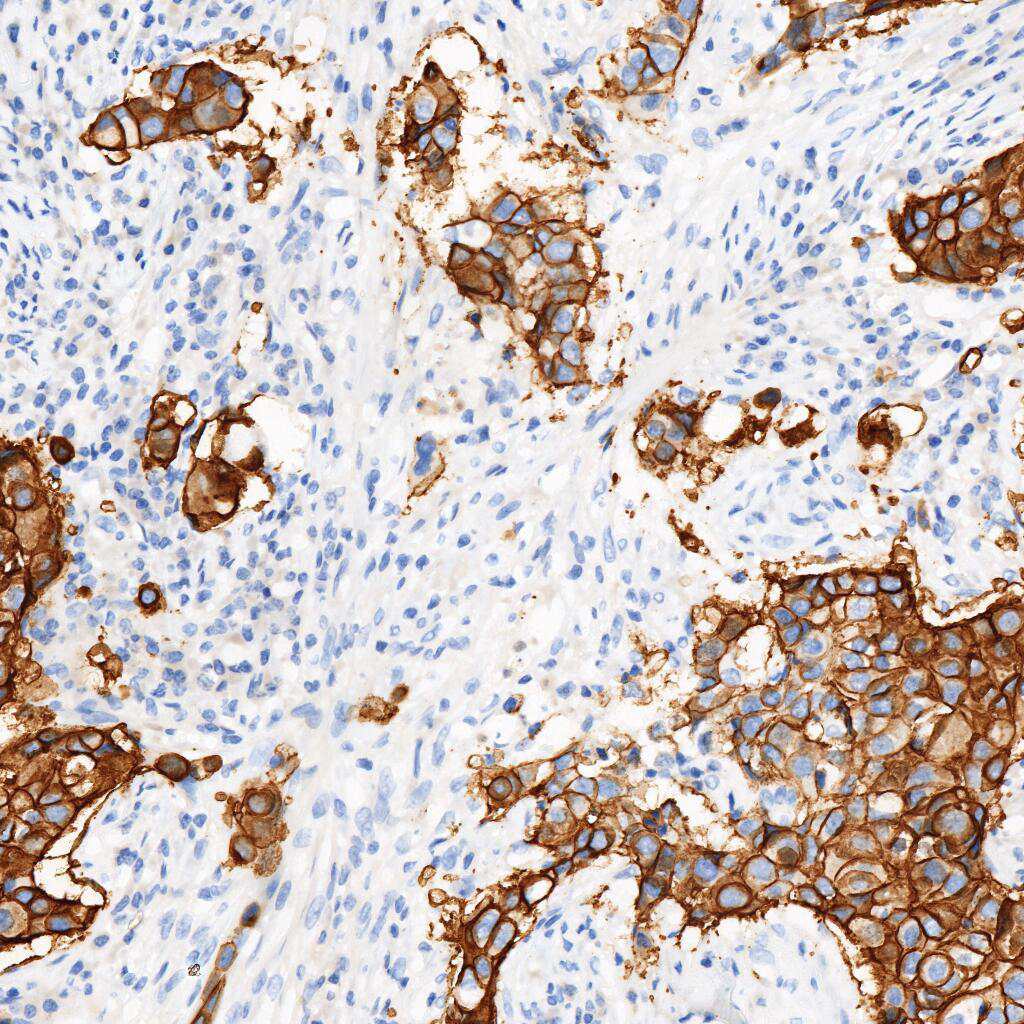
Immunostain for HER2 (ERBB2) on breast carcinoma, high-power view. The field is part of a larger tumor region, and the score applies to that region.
The region scores 3+, a score defined as strong, complete circumferential membrane staining in more than 10% of tumor cells. The result is positive.